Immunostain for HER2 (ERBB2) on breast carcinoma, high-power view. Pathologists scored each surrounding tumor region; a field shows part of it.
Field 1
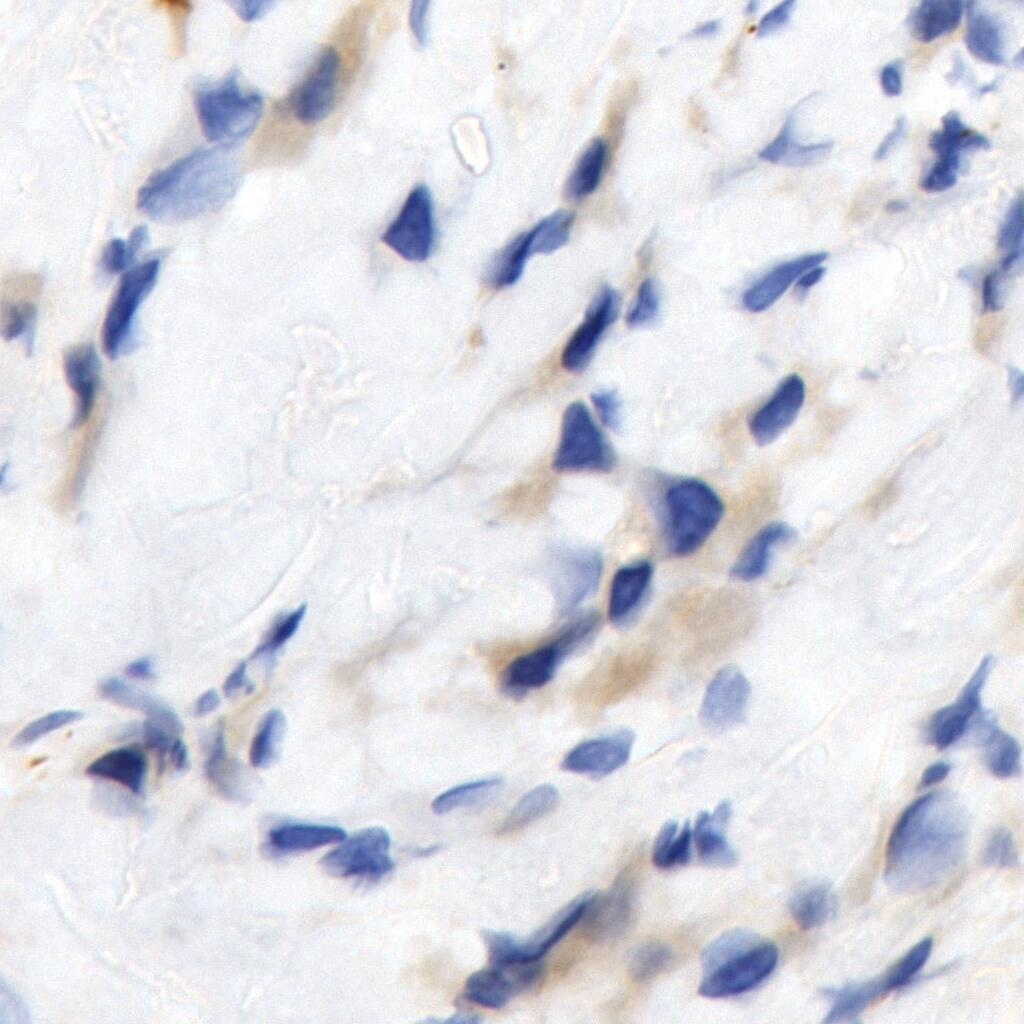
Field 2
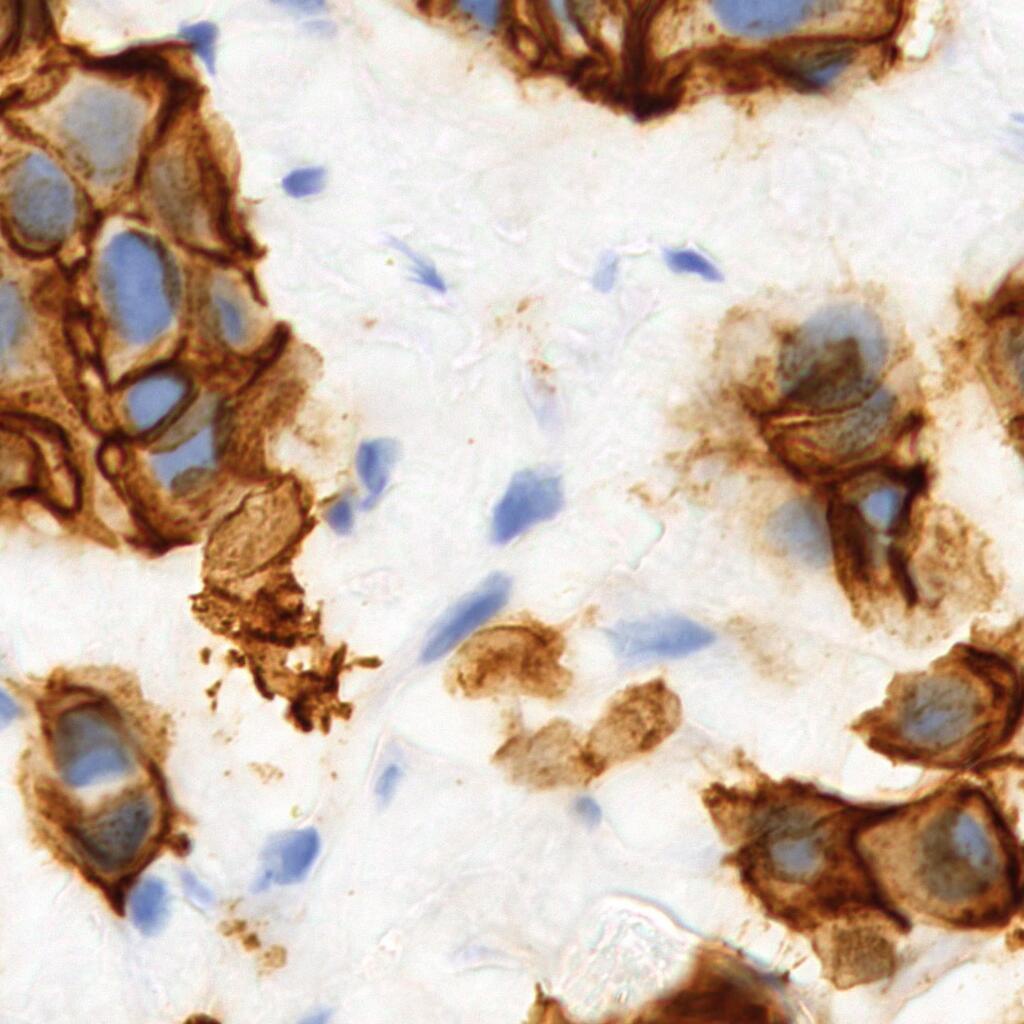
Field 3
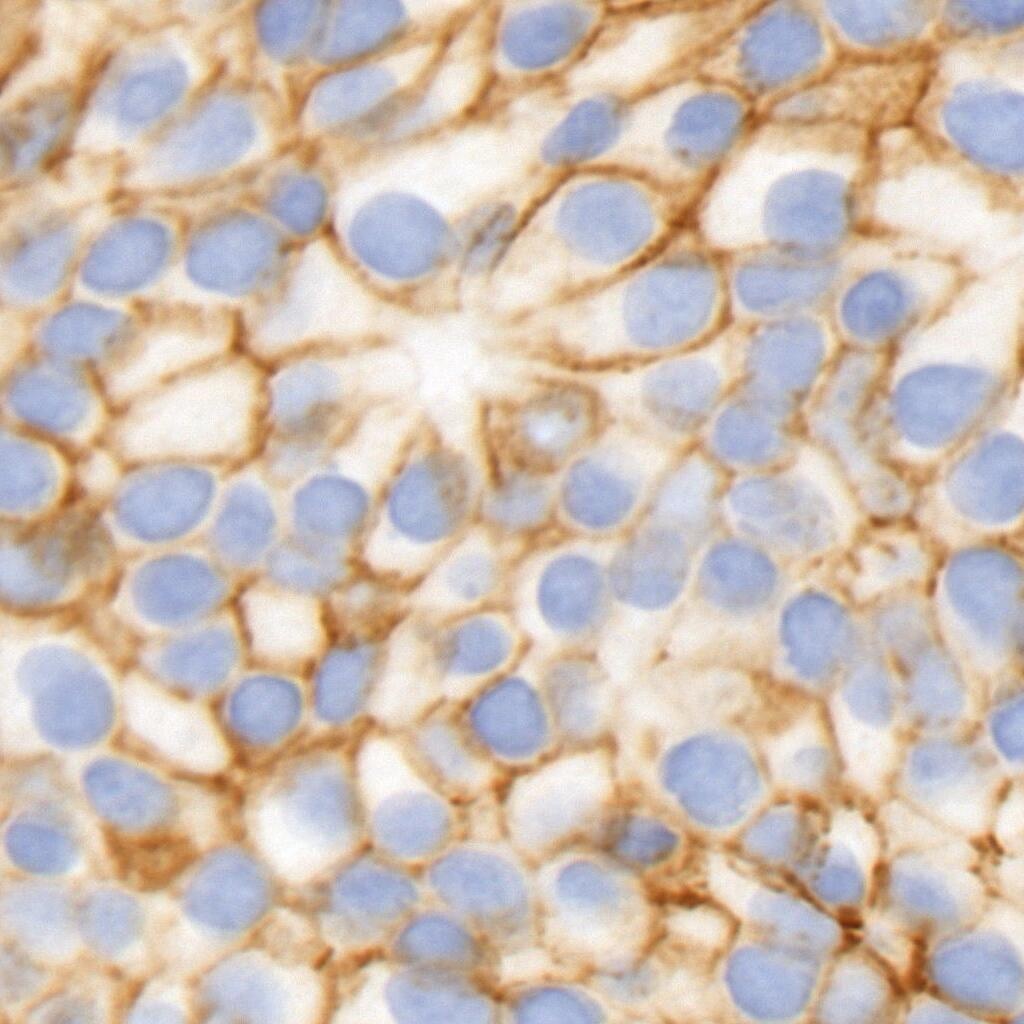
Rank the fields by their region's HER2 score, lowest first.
Field 1 (0), Field 3 (2+), Field 2 (3+).
Field 1: negative.
Field 2: positive.
Field 3: equivocal.